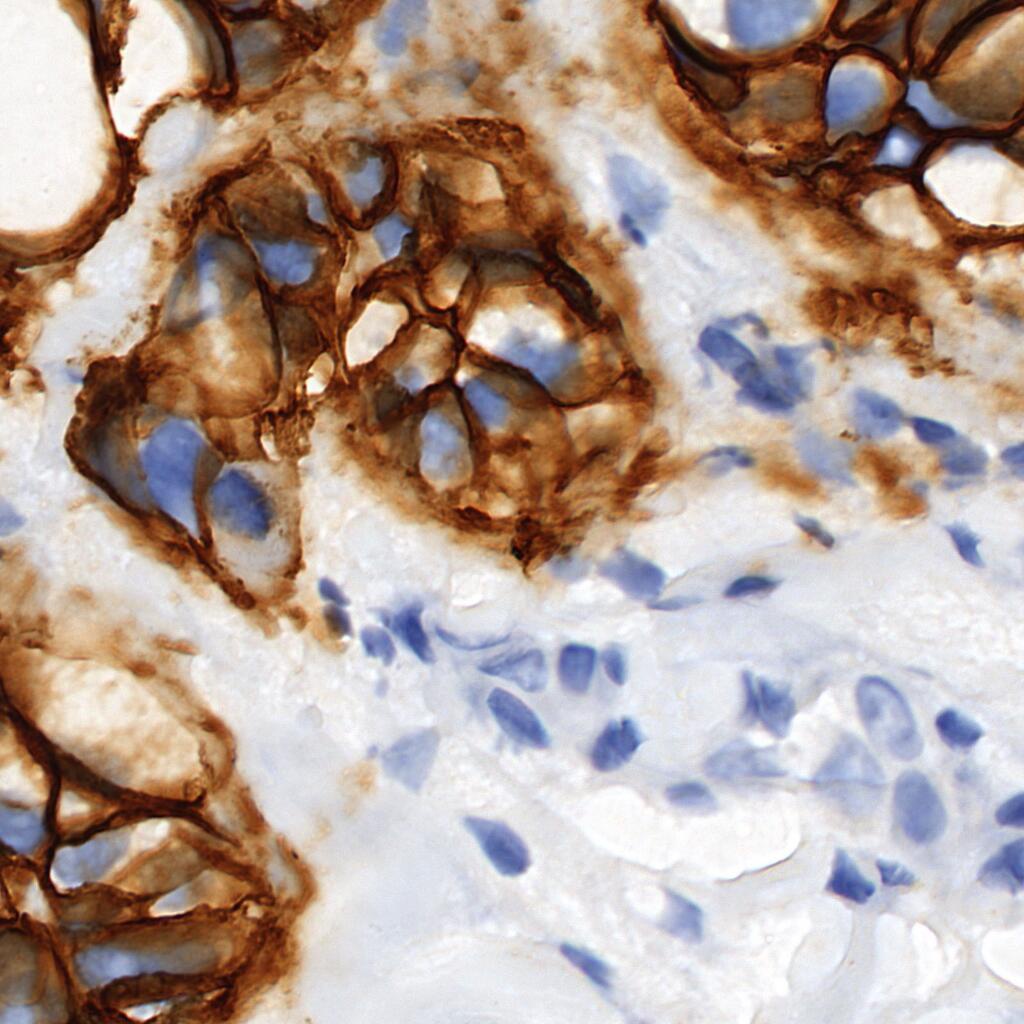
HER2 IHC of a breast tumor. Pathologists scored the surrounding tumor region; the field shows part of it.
The region scores 3+, which is positive.